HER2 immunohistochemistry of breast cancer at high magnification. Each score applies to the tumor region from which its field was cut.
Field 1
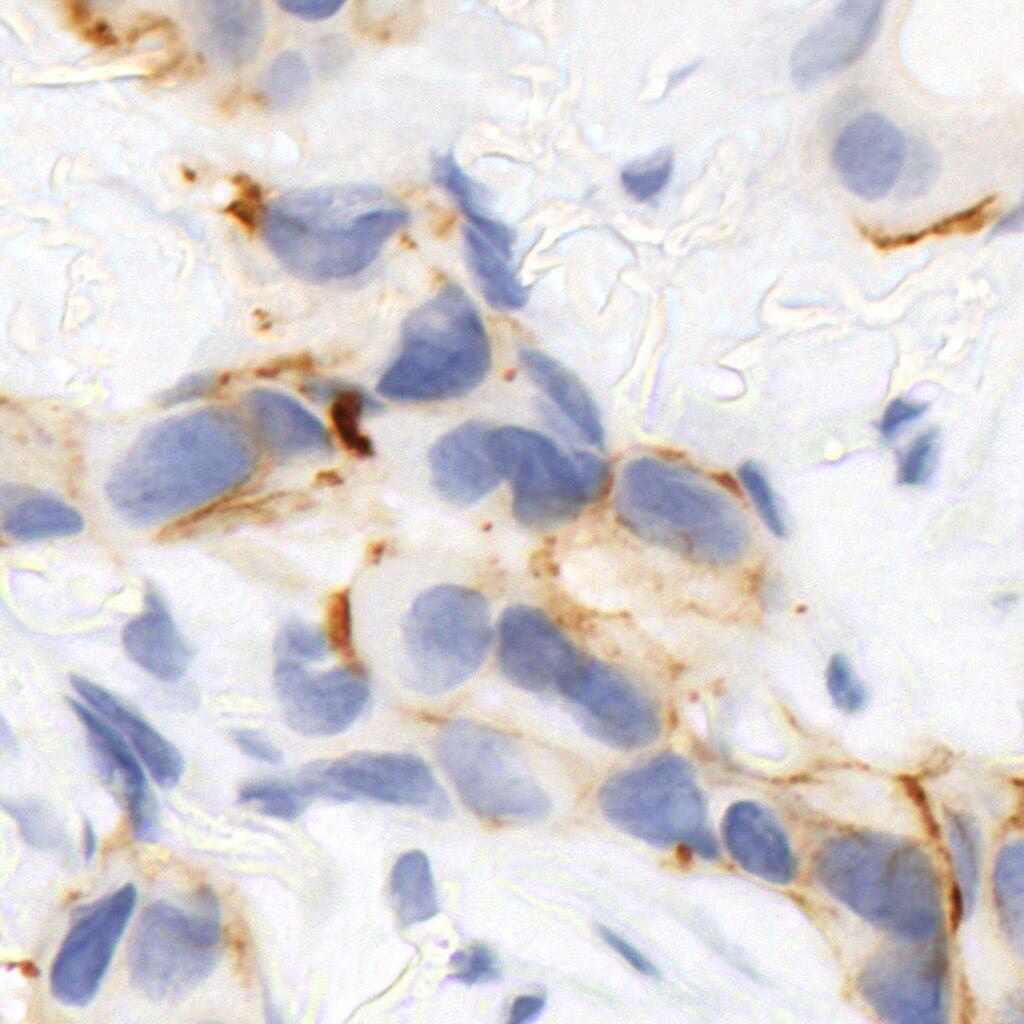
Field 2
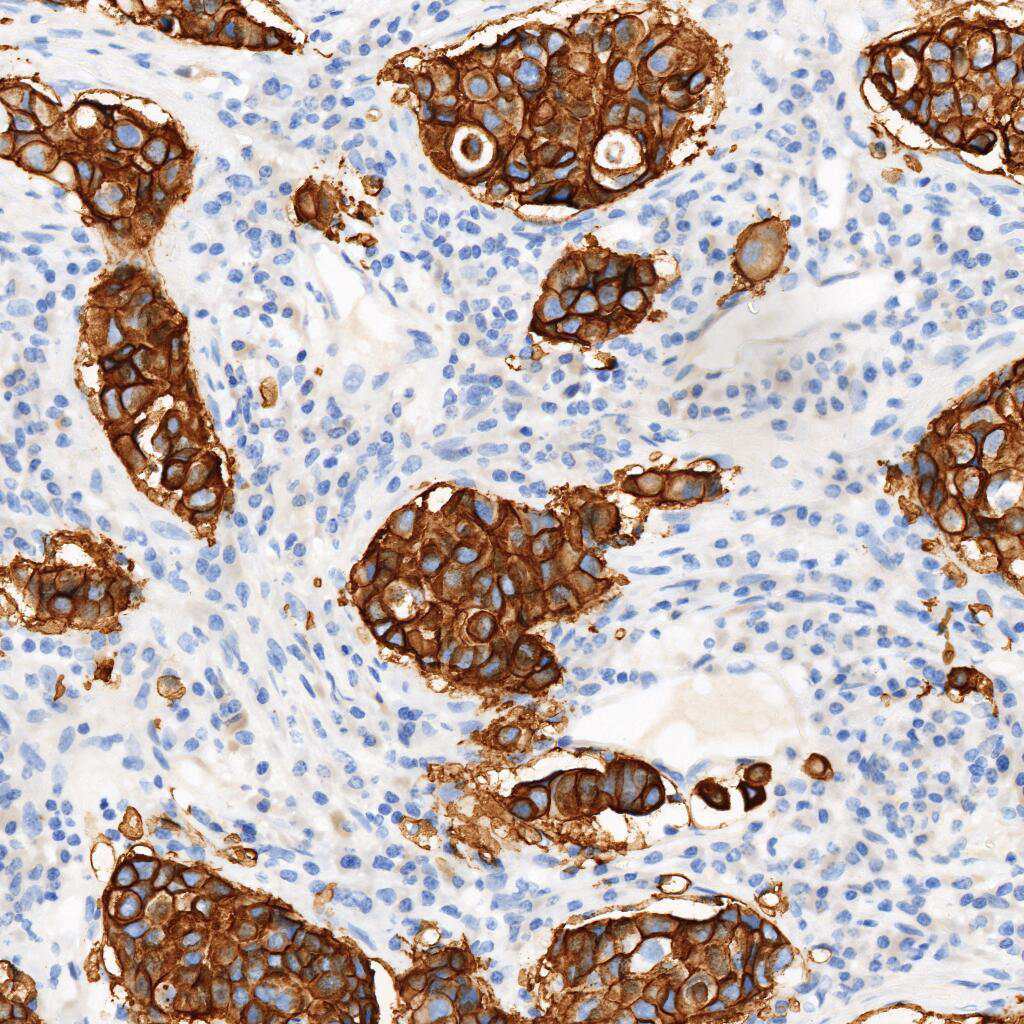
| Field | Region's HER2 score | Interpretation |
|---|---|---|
| 1 | 1+ | negative |
| 2 | 3+ | positive |